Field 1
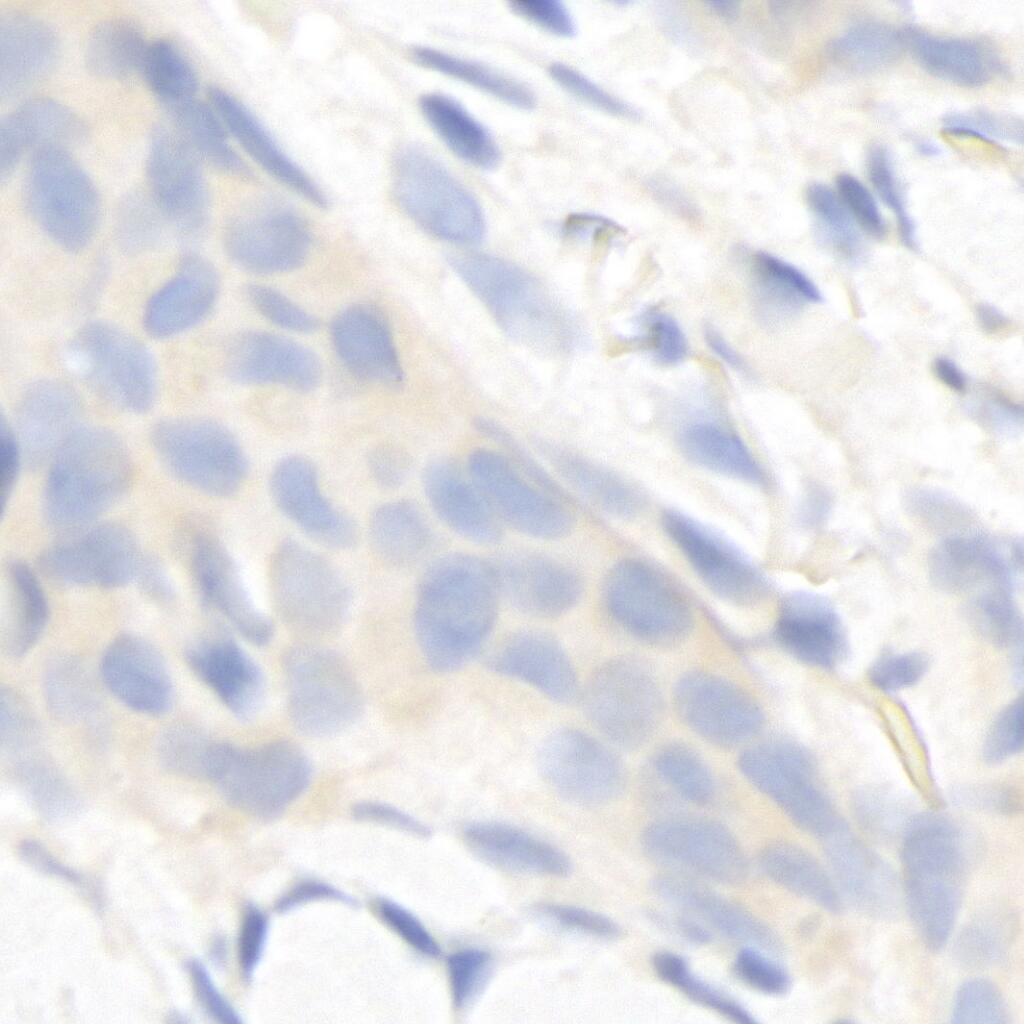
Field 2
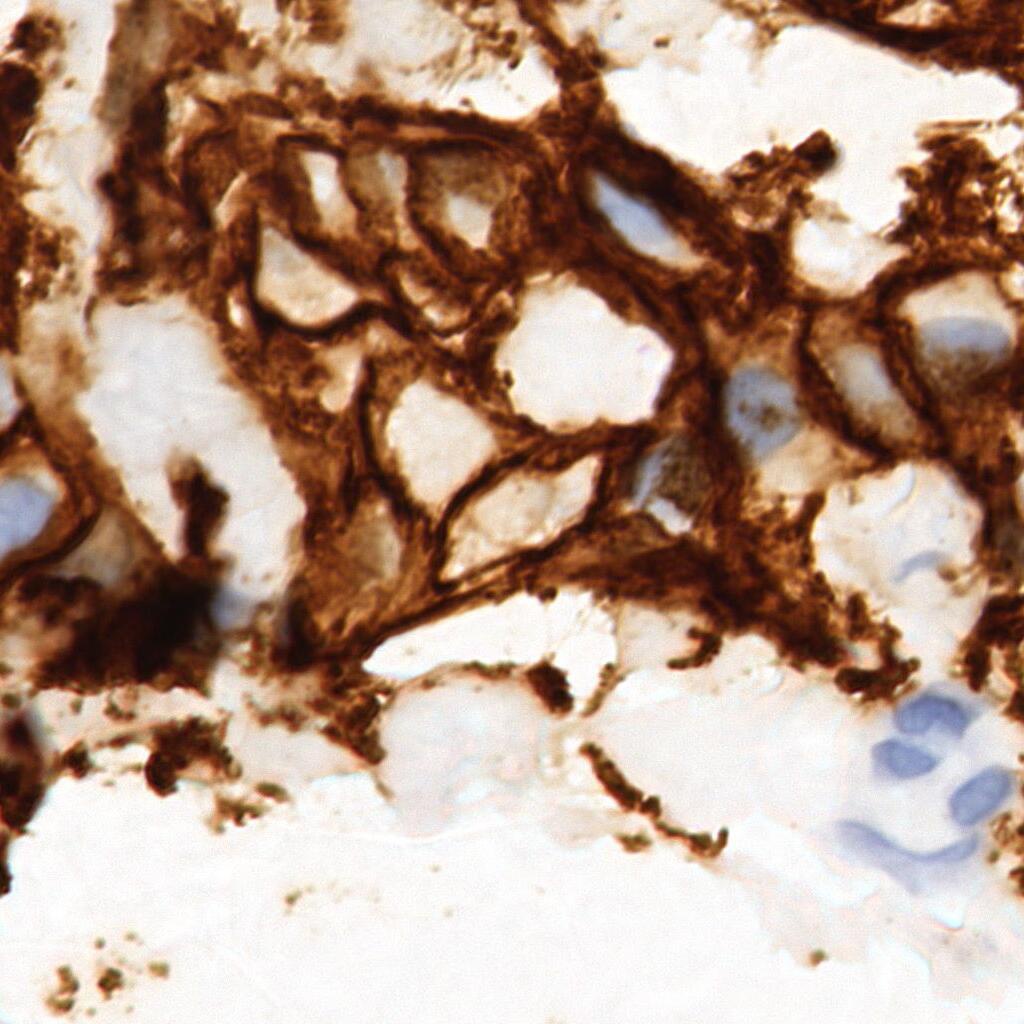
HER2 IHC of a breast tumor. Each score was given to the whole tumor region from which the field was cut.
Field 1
Region's HER2 IHC score: 0
Interpretation: negative
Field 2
HER2 score of the region: 3+
Interpretation: positive